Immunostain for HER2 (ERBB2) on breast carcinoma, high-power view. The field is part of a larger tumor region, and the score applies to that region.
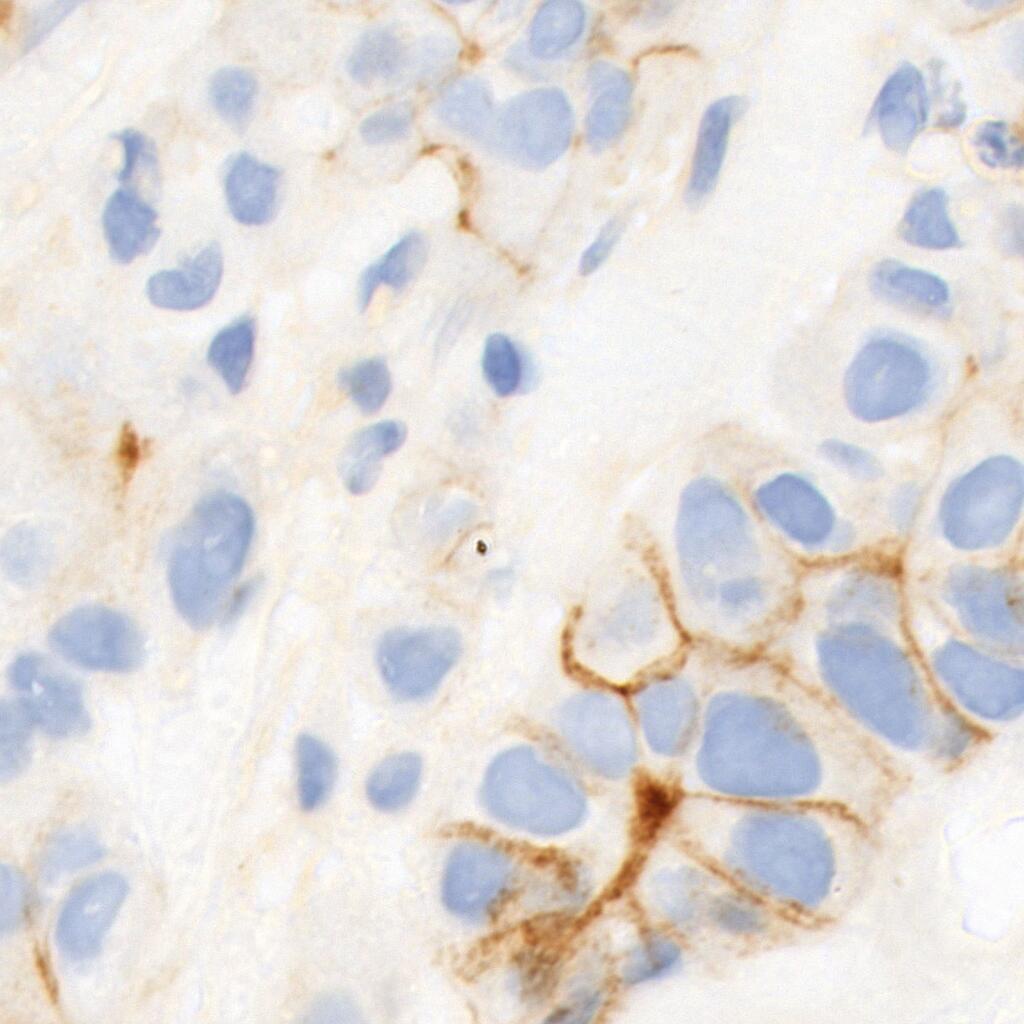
IHC score of the tumor region: 1+
Interpretation: negative